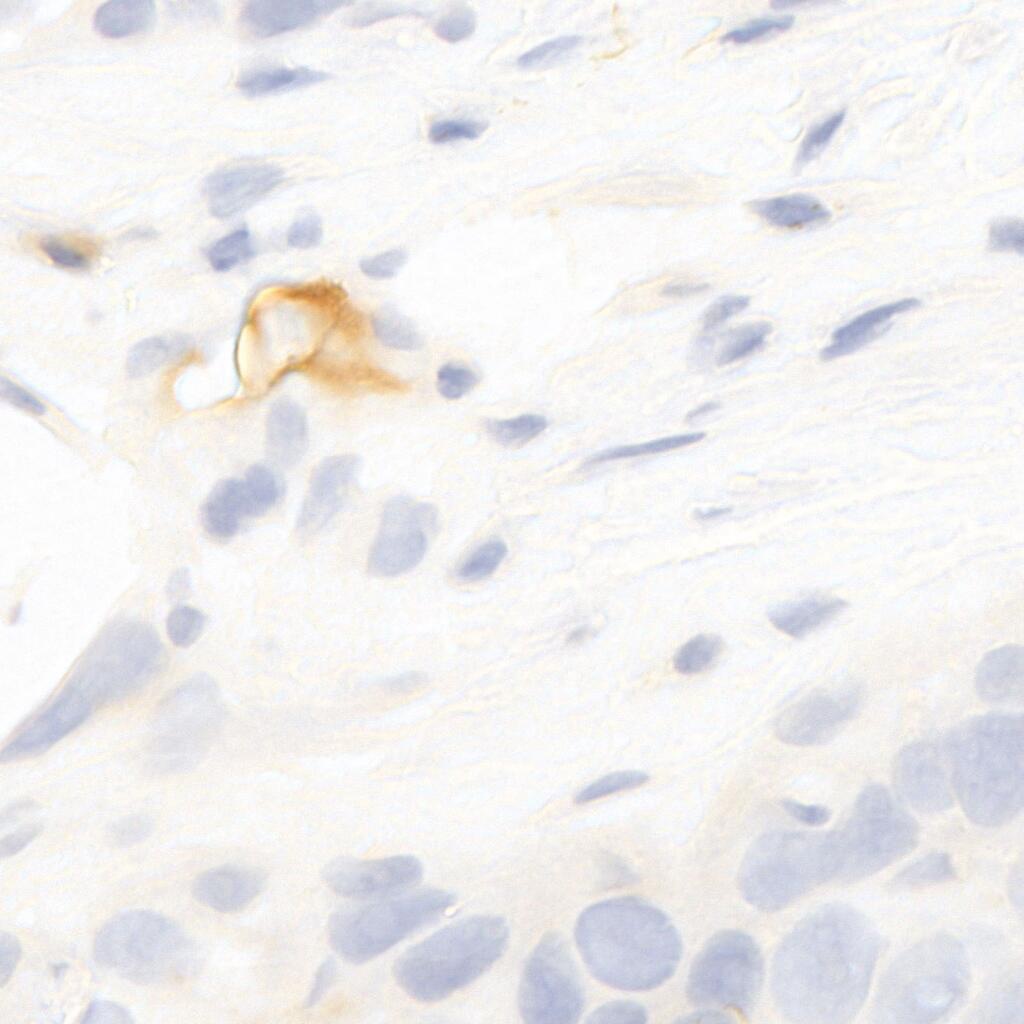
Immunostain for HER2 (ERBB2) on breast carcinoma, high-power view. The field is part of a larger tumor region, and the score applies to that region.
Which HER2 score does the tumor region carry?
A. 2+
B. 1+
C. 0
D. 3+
C. 0